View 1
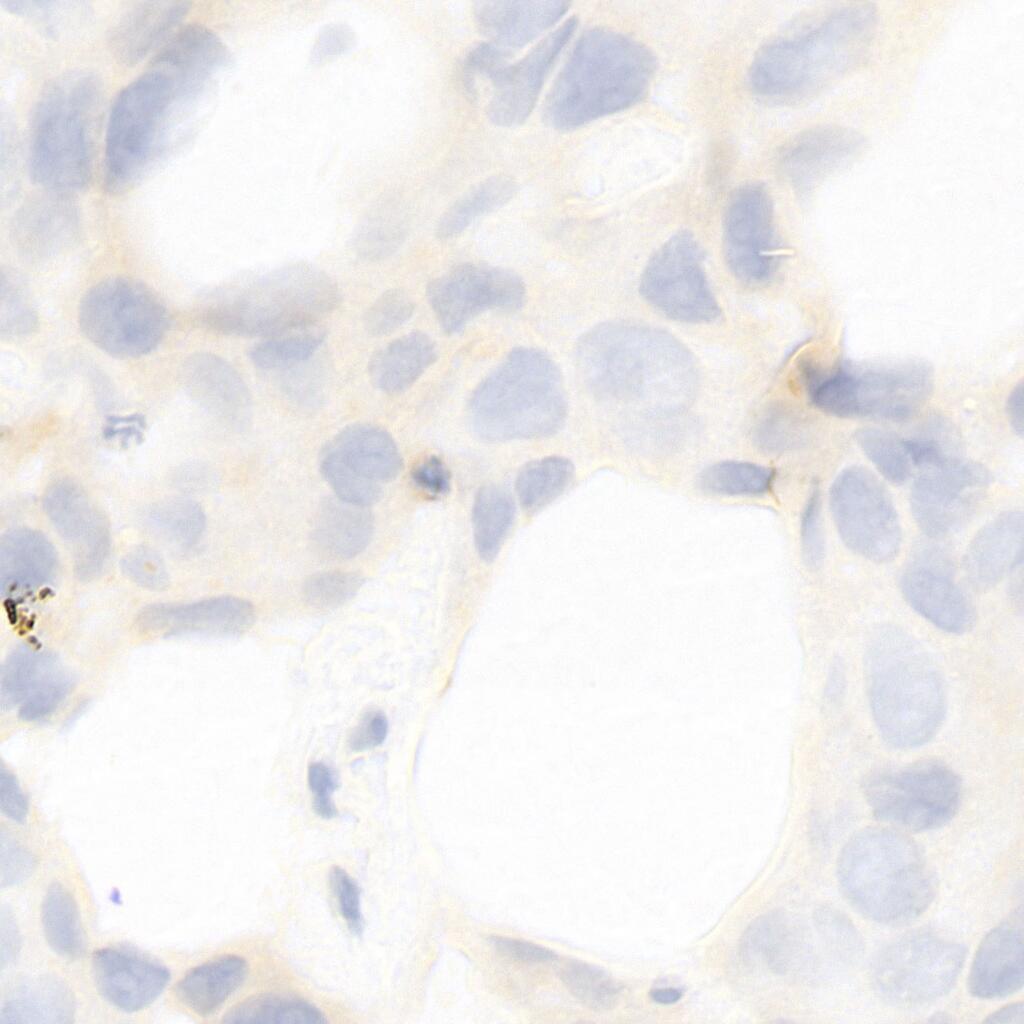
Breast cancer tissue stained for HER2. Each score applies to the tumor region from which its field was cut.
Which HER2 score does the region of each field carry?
HER2 score of the region: 0, negative.
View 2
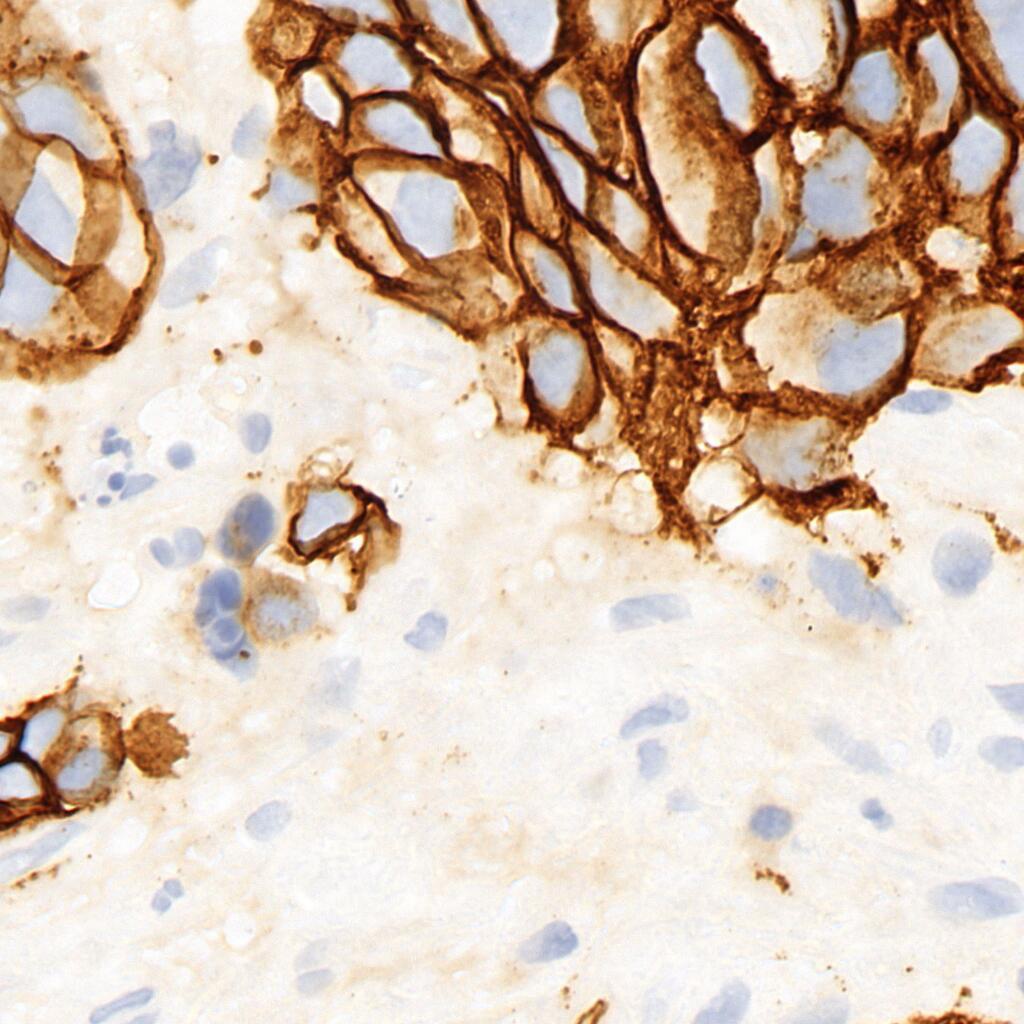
HER2 score of the region: 3+, positive. This score means intense, complete circumferential membrane staining in over 10% of tumor cells.